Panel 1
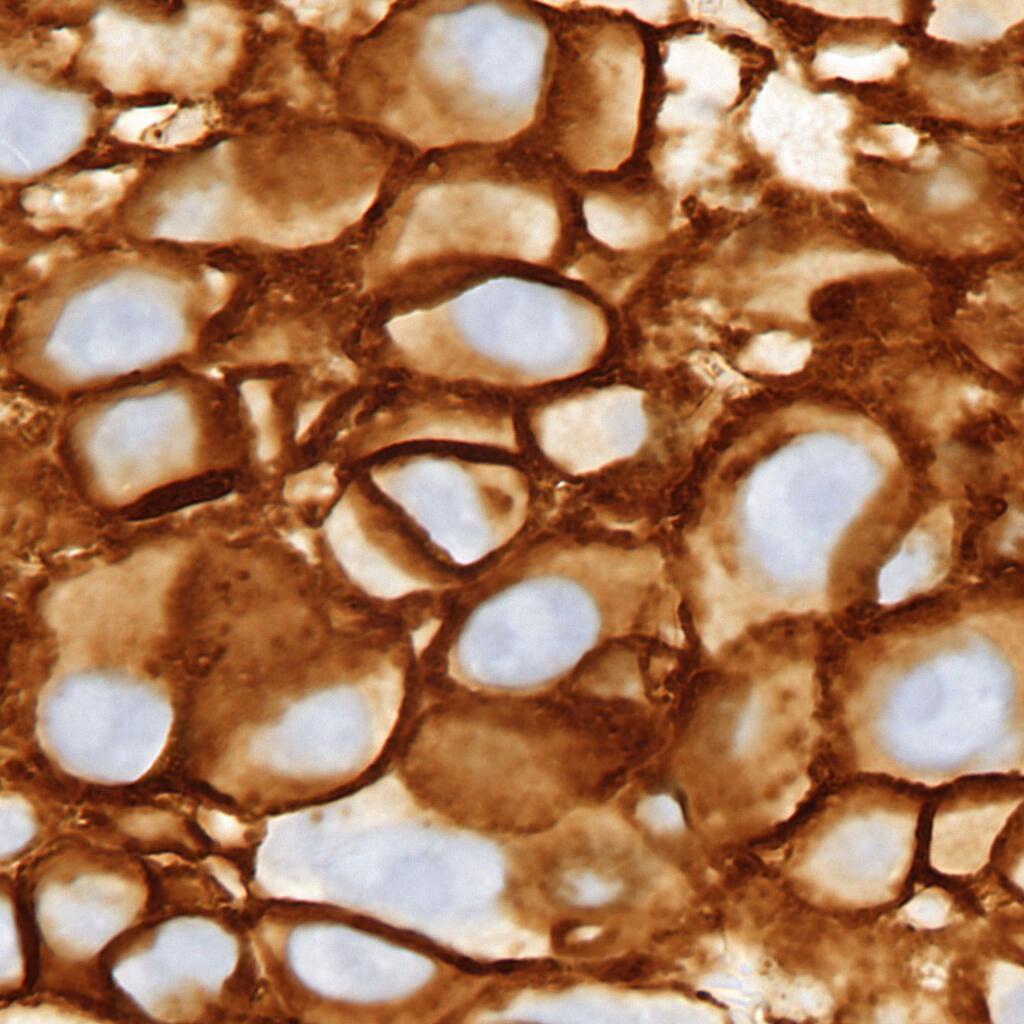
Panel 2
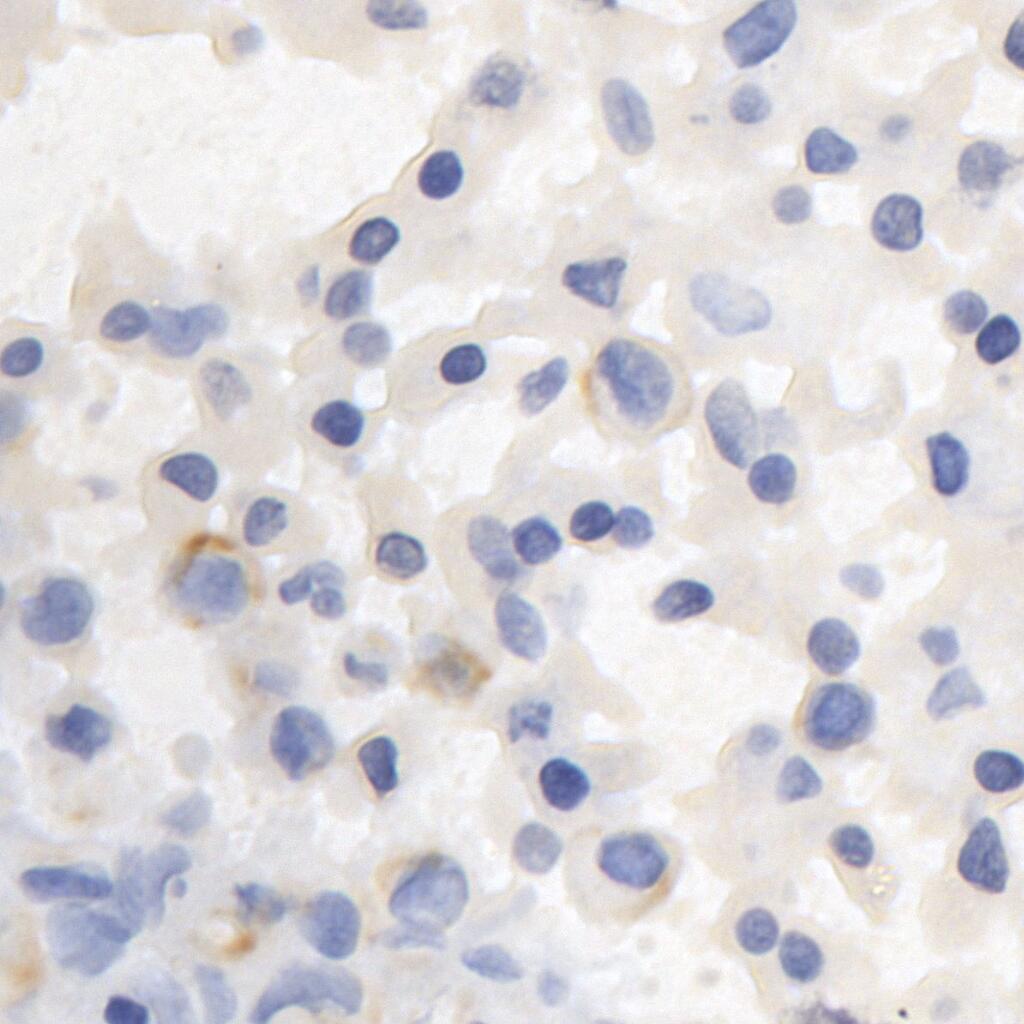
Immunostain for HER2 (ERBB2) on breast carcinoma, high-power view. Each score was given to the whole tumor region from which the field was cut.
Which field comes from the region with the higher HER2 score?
The region of Panel 1 (3+) scores higher than the region of Panel 2 (0).
Panel 1: positive.
Panel 2: negative.